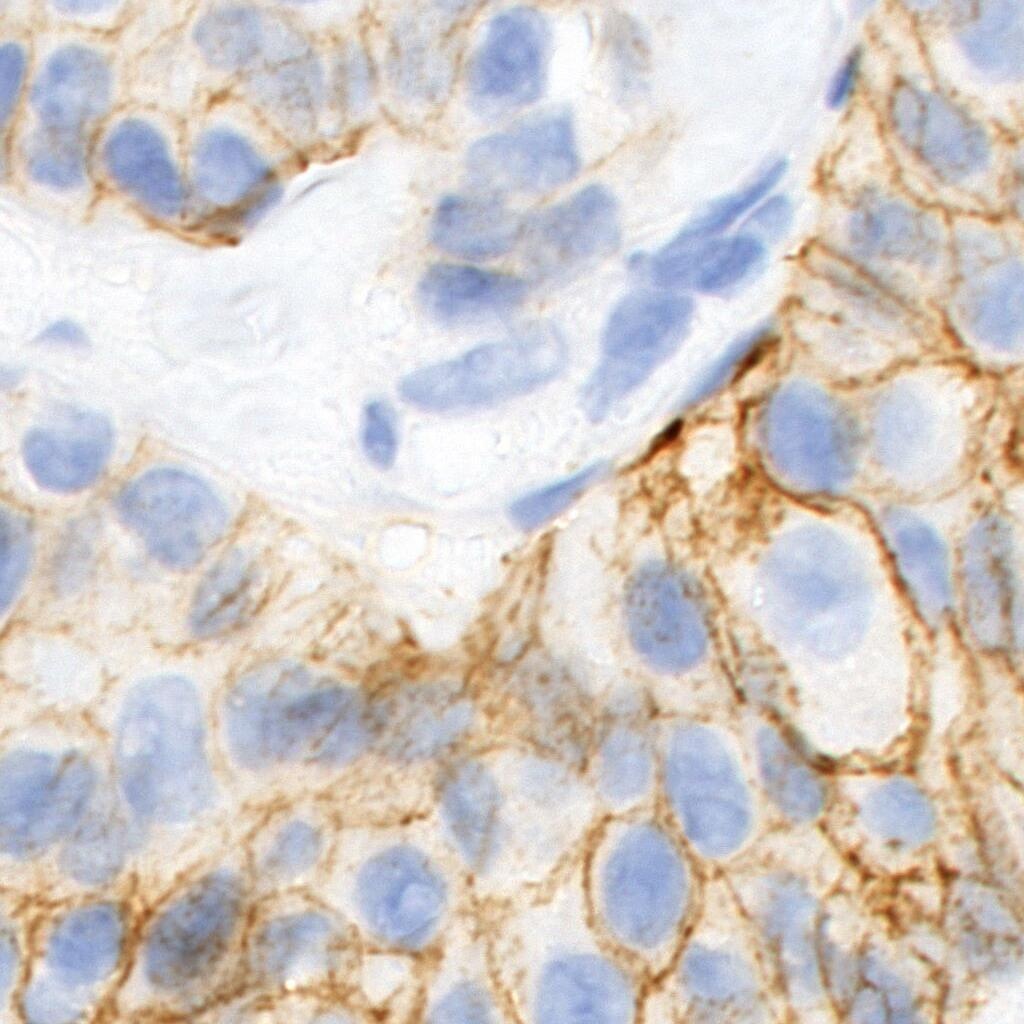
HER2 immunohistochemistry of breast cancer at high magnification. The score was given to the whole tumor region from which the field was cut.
{"region_her2_ihc_score": "2+", "interpretation": "equivocal"}